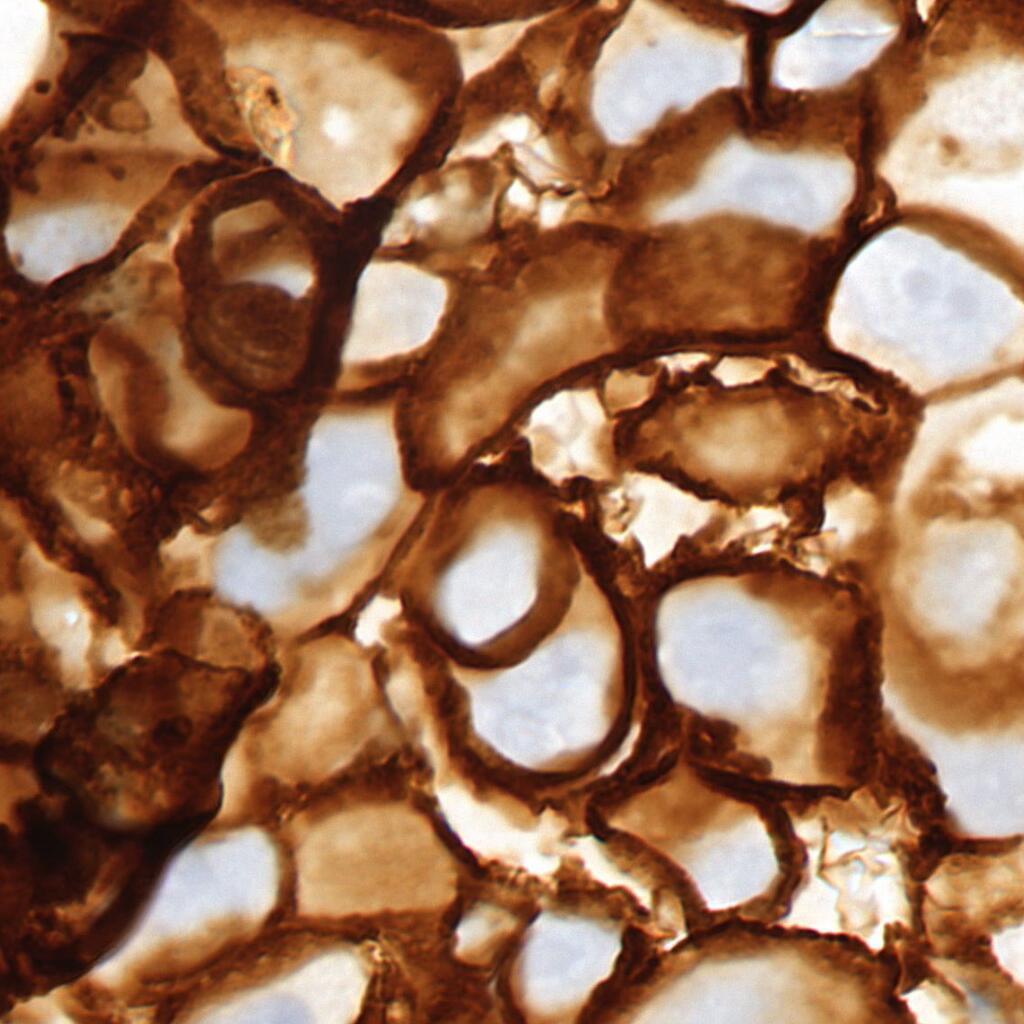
HER2 immunohistochemistry of breast cancer at high magnification.
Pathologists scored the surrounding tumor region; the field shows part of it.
HER2 score of the region: 3+
Interpretation: positive